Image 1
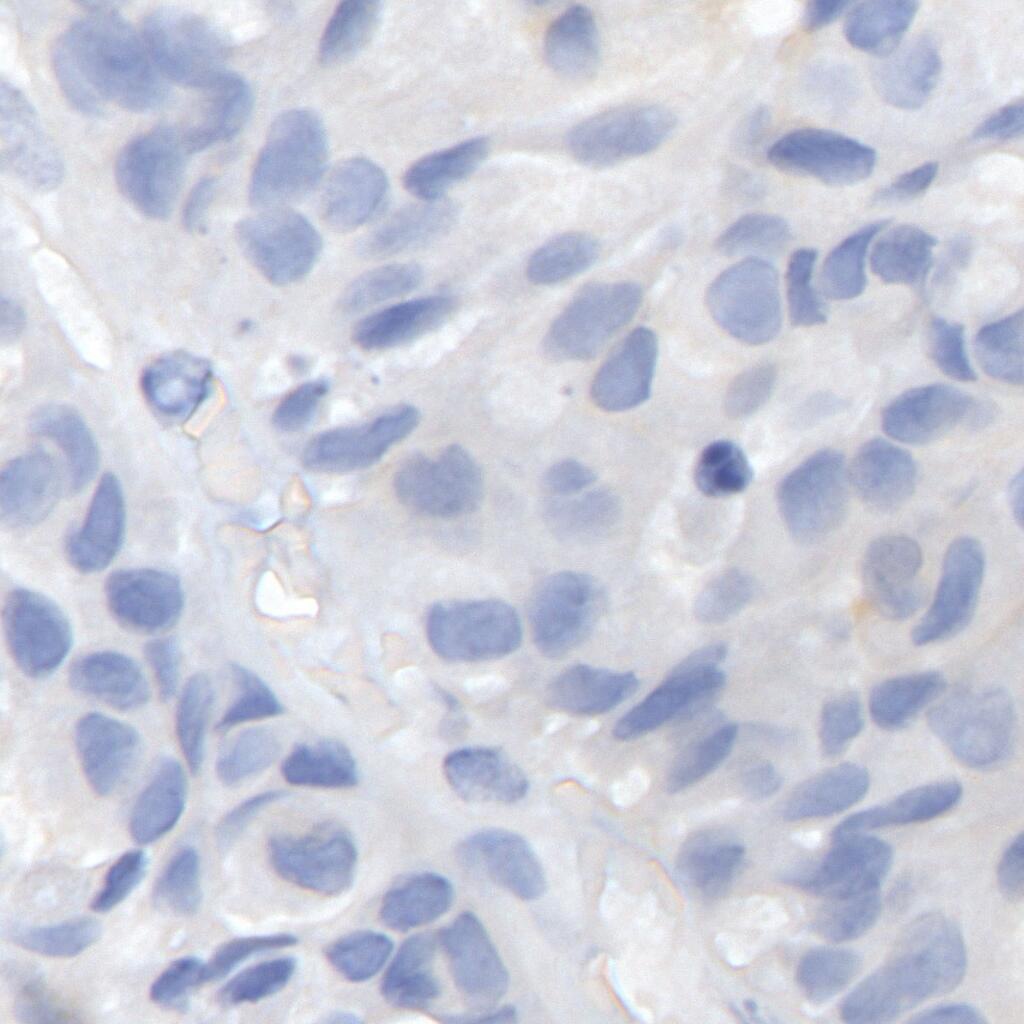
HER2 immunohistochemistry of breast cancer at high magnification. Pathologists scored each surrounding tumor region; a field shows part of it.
{"region_her2_score": "0", "interpretation": "negative"}
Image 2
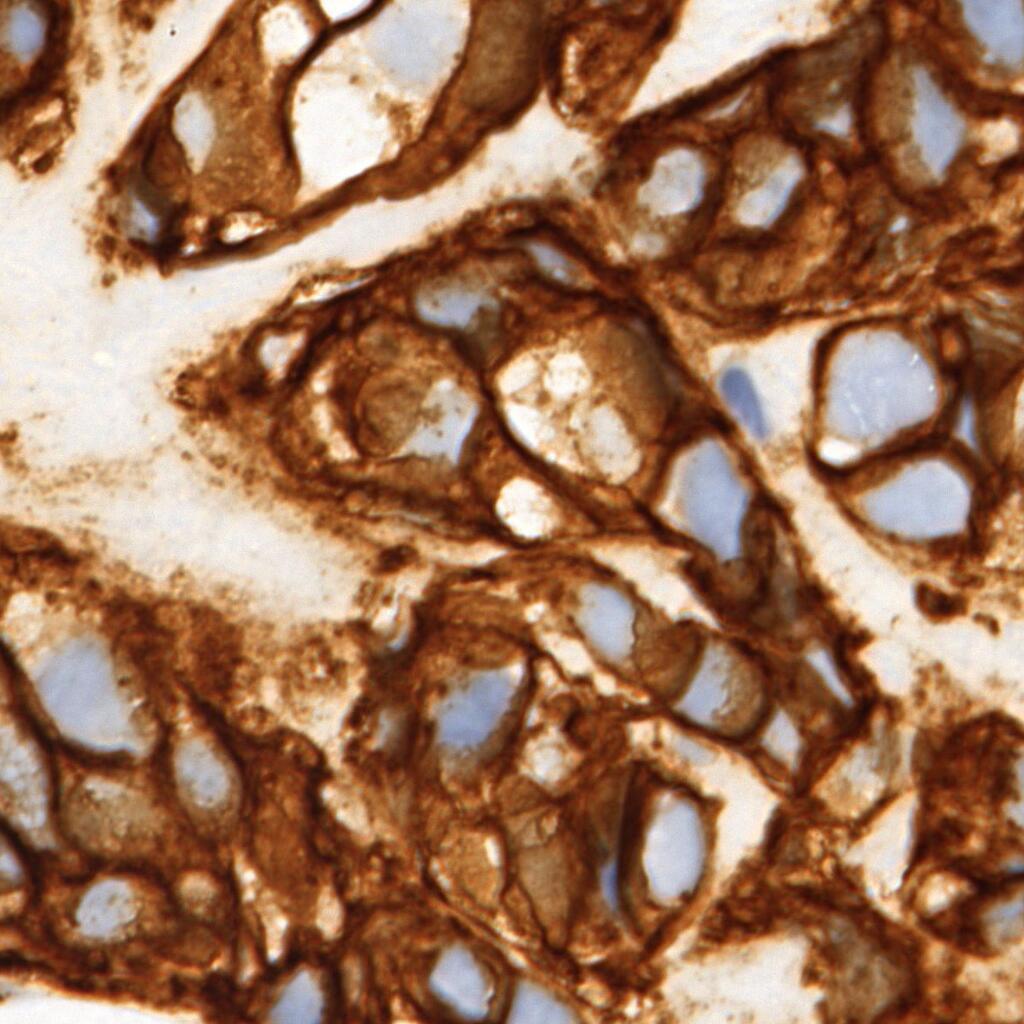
{"region_her2_ihc_score": "3+", "interpretation": "positive"}
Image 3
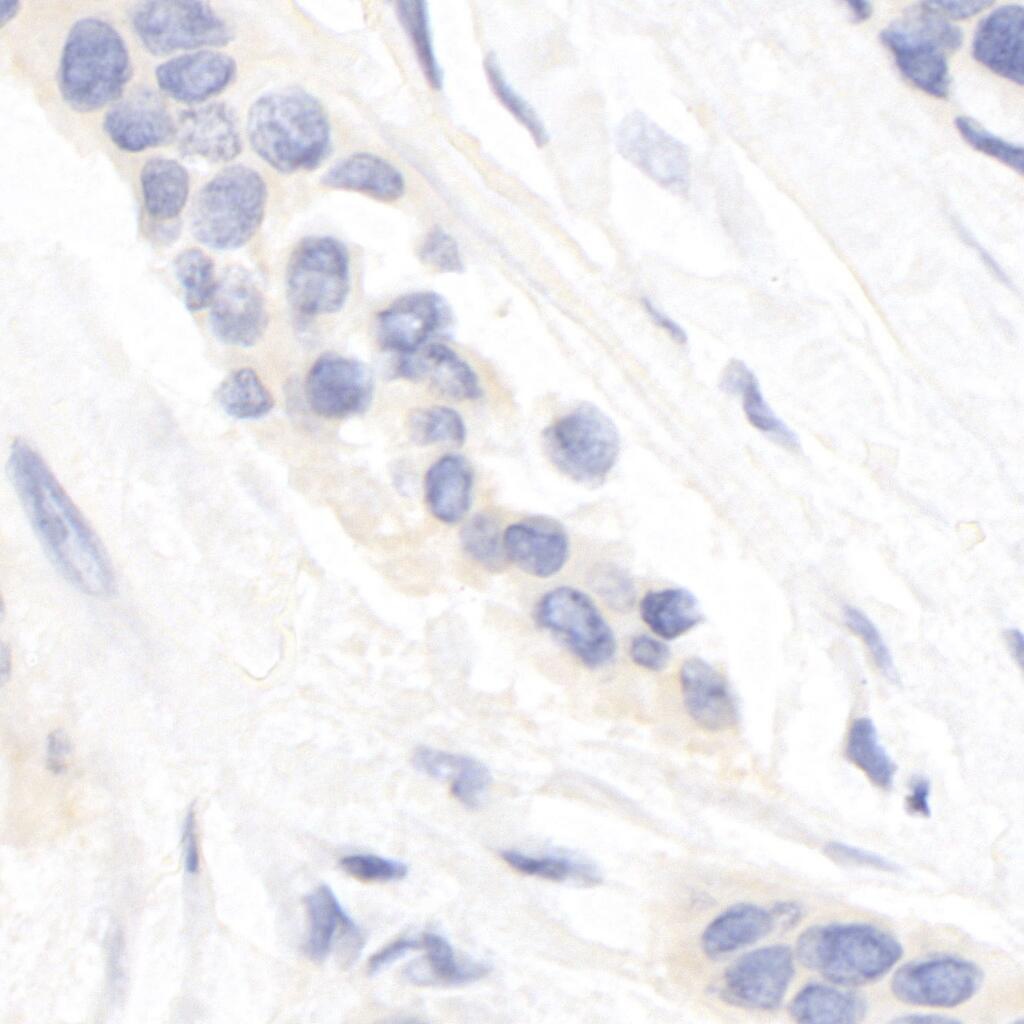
{"region_her2_score": "0", "interpretation": "negative"}
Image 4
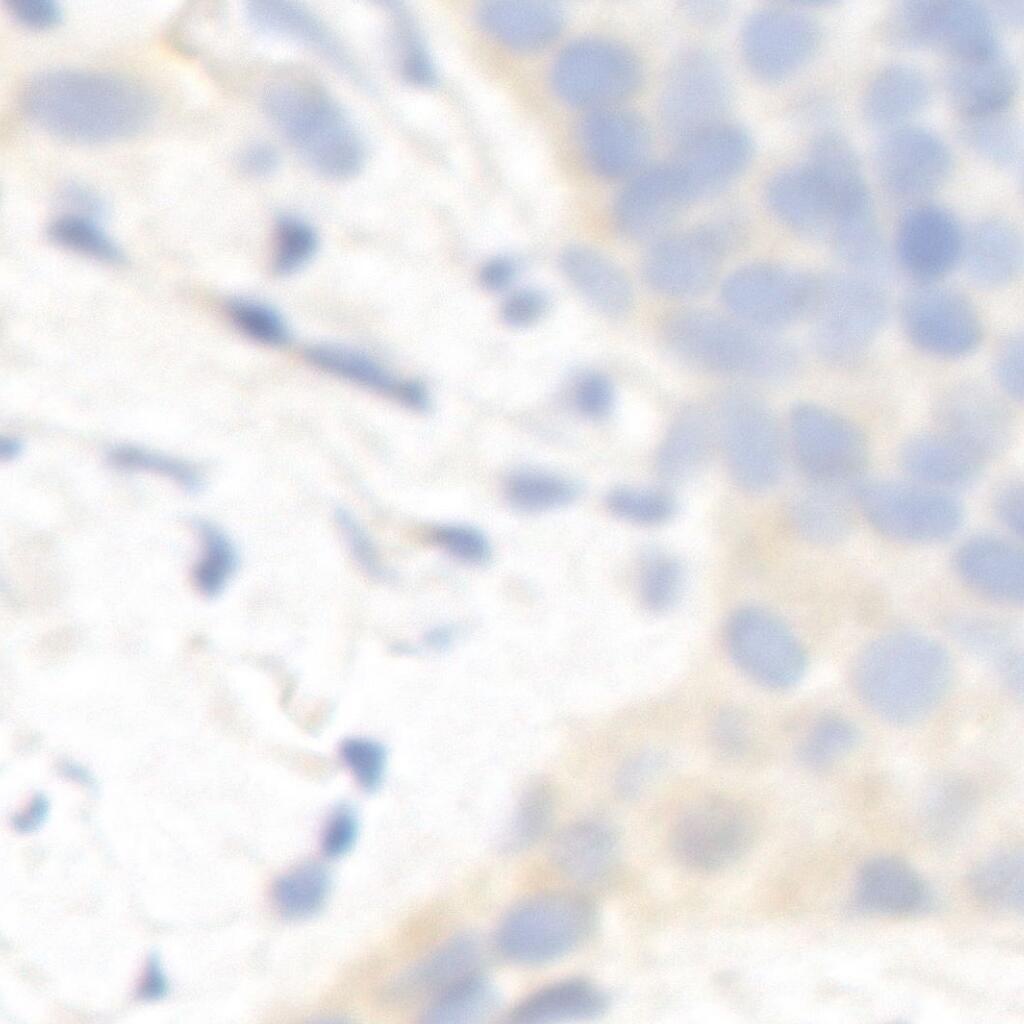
{"region_her2_ihc_score": "0", "interpretation": "negative"}